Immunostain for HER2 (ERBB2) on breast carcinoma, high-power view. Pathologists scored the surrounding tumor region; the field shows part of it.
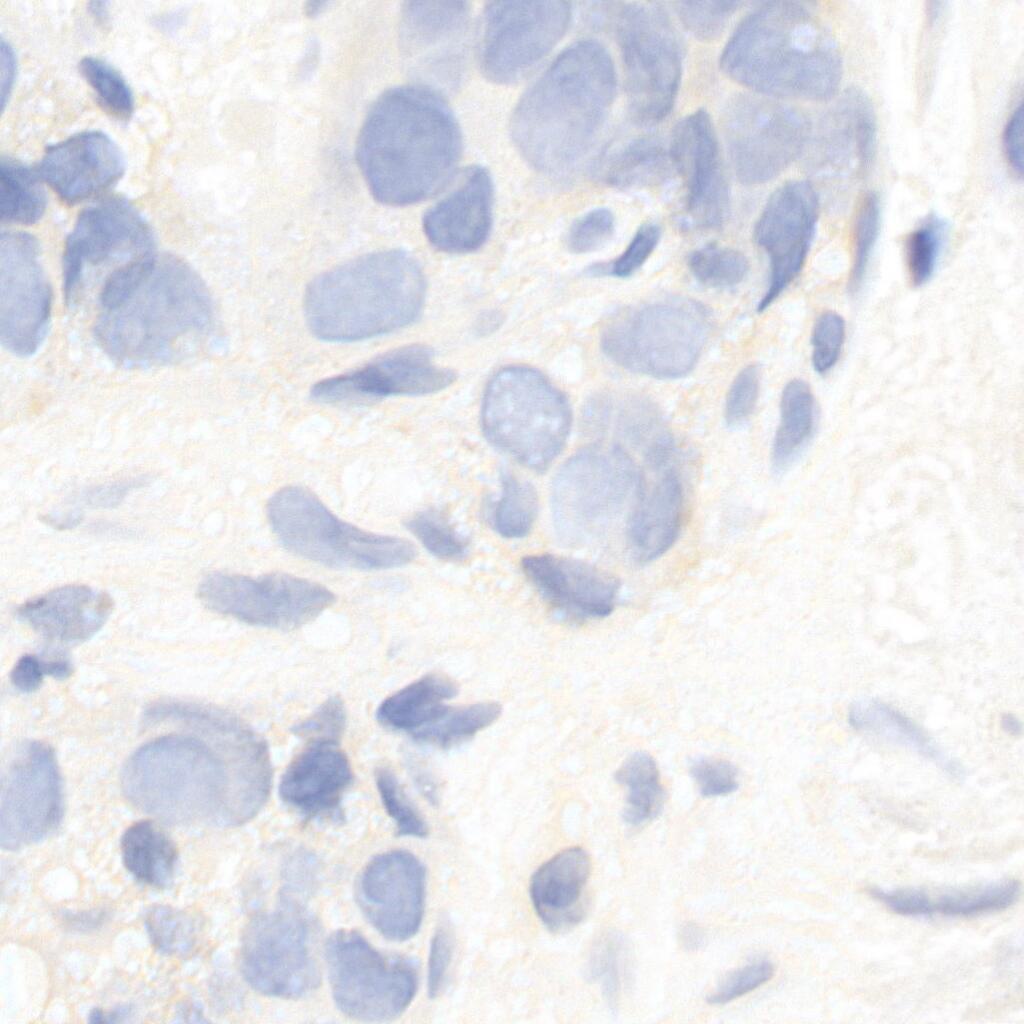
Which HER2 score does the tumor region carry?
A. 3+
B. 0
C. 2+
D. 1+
B. 0